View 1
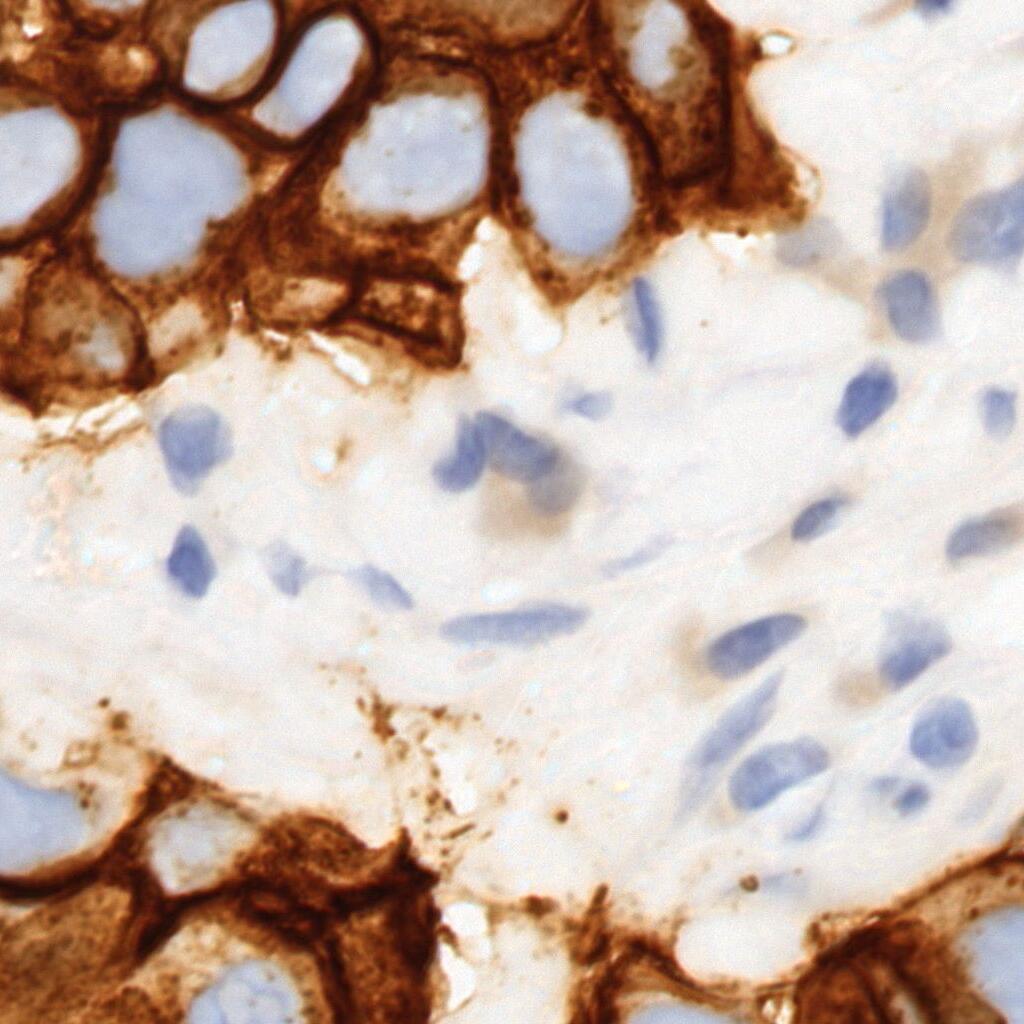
HER2 IHC of a breast tumor.
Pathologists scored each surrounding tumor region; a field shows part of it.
HER2 score of the region: 3+
Interpretation: positive
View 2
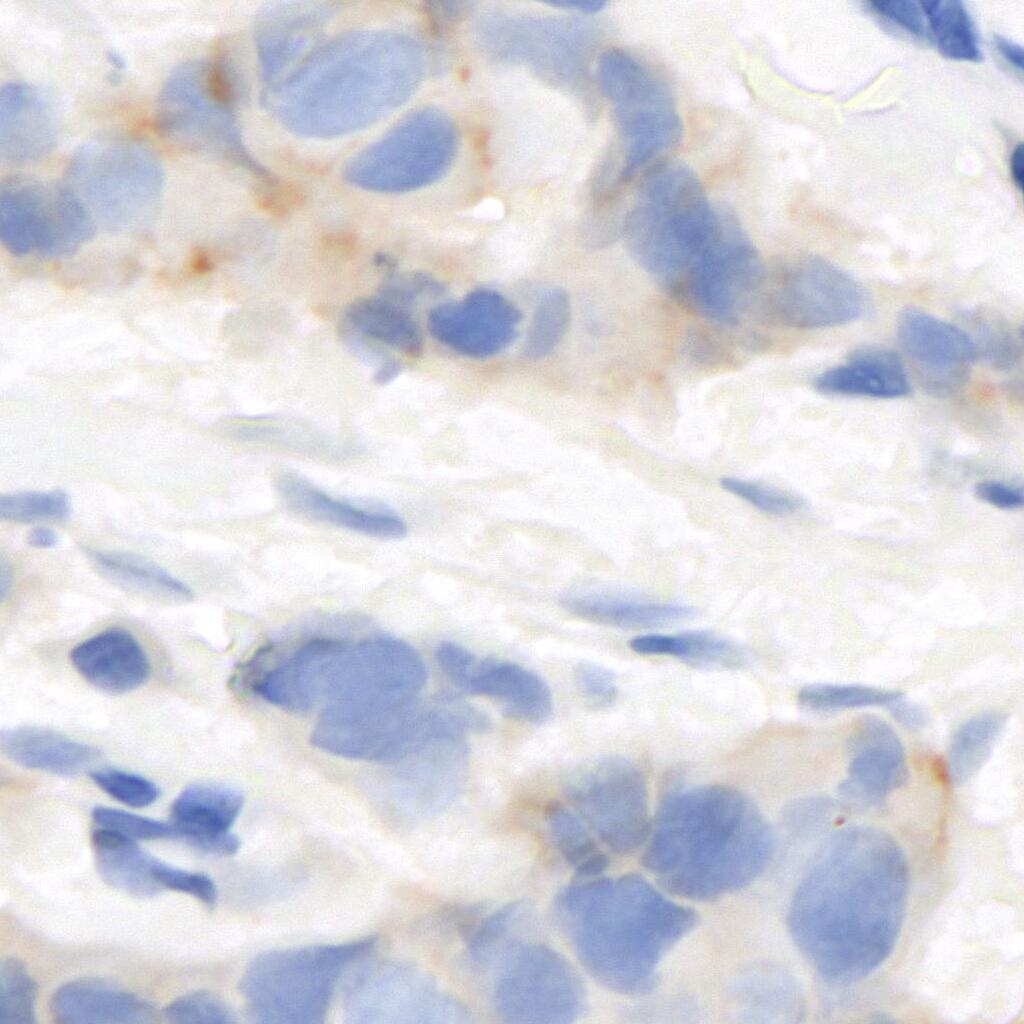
HER2 score of the region: 1+
Interpretation: negative
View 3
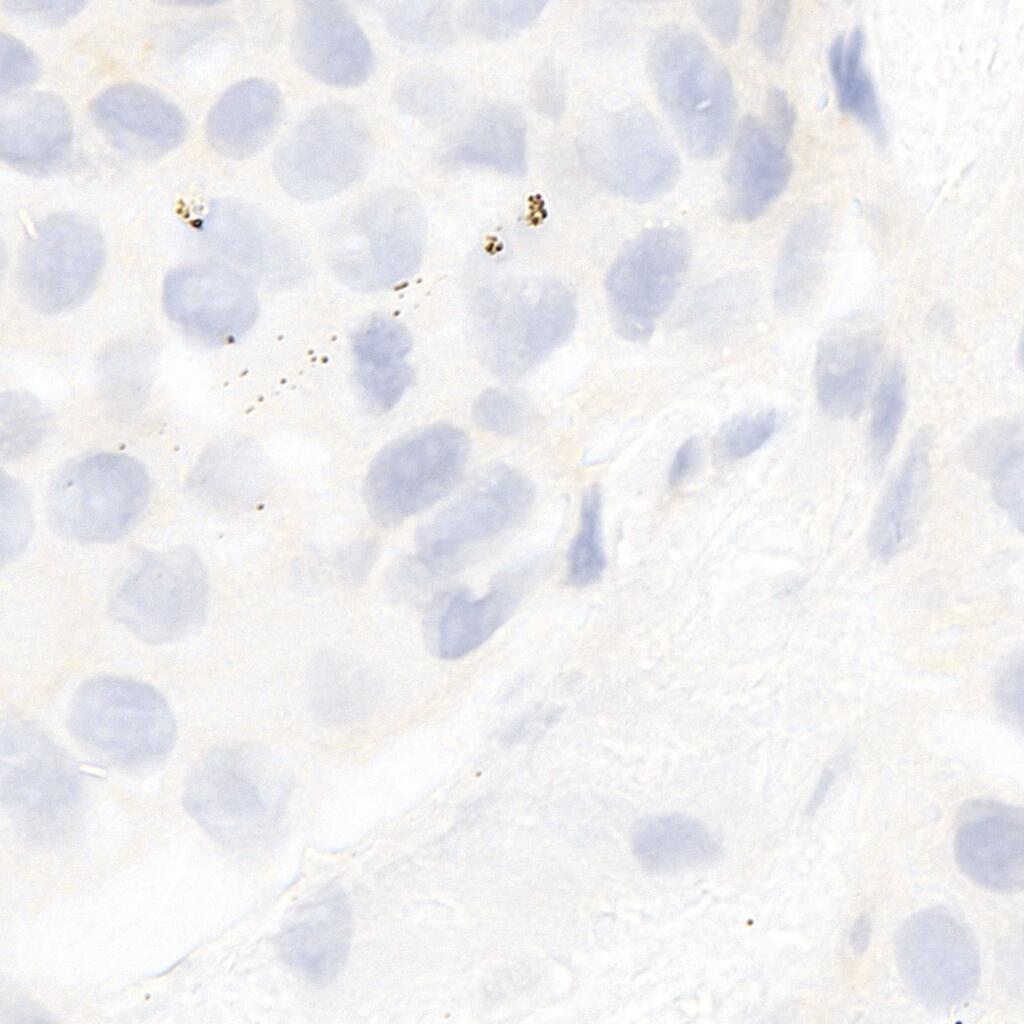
HER2 score of the region: 0
Interpretation: negative